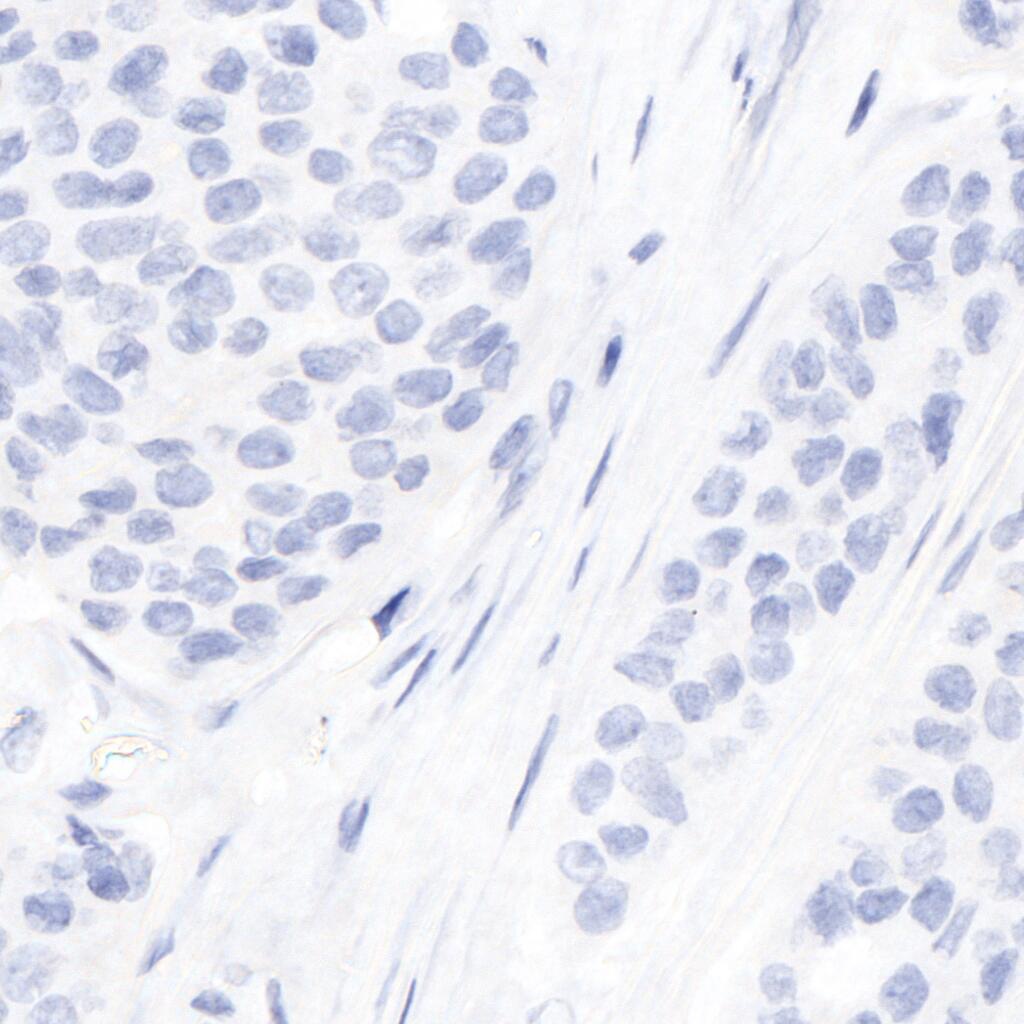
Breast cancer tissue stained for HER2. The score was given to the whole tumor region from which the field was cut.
HER2 score of the region: 0
Interpretation: negative